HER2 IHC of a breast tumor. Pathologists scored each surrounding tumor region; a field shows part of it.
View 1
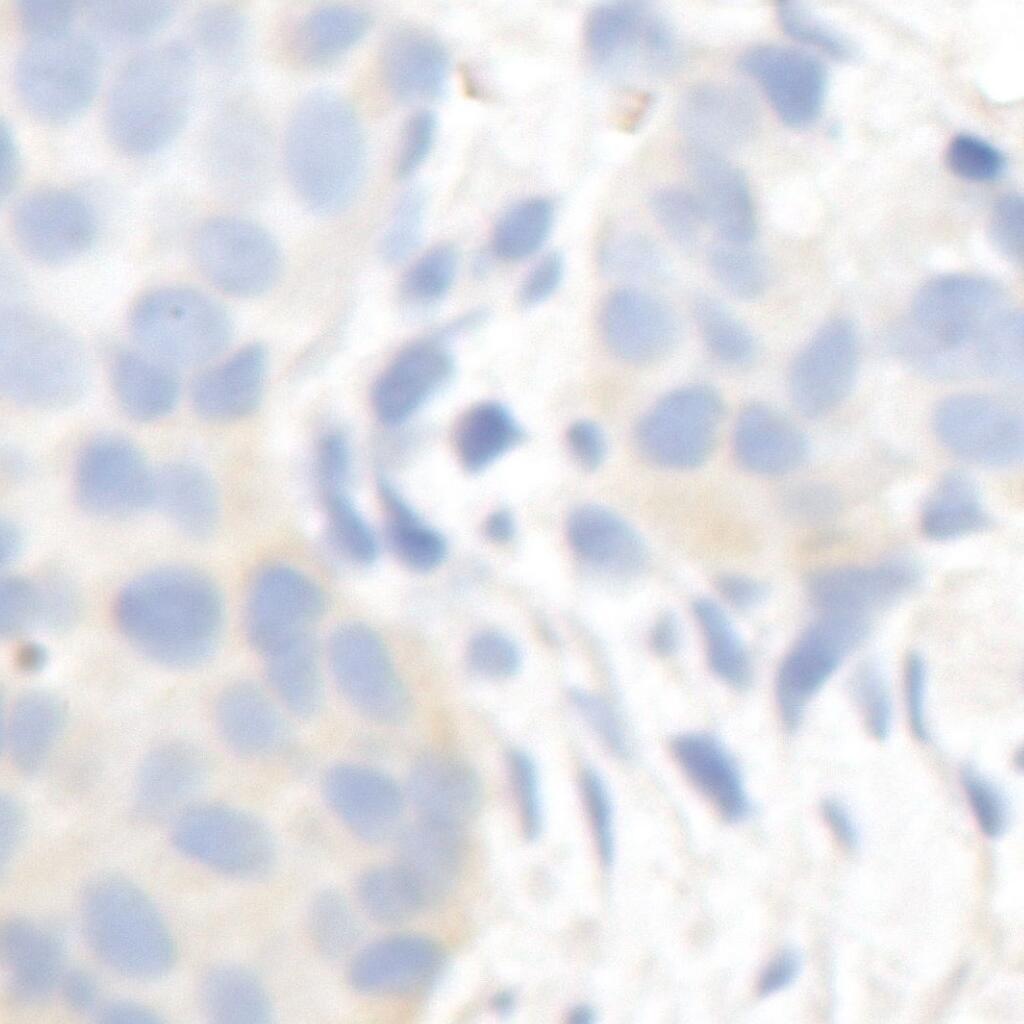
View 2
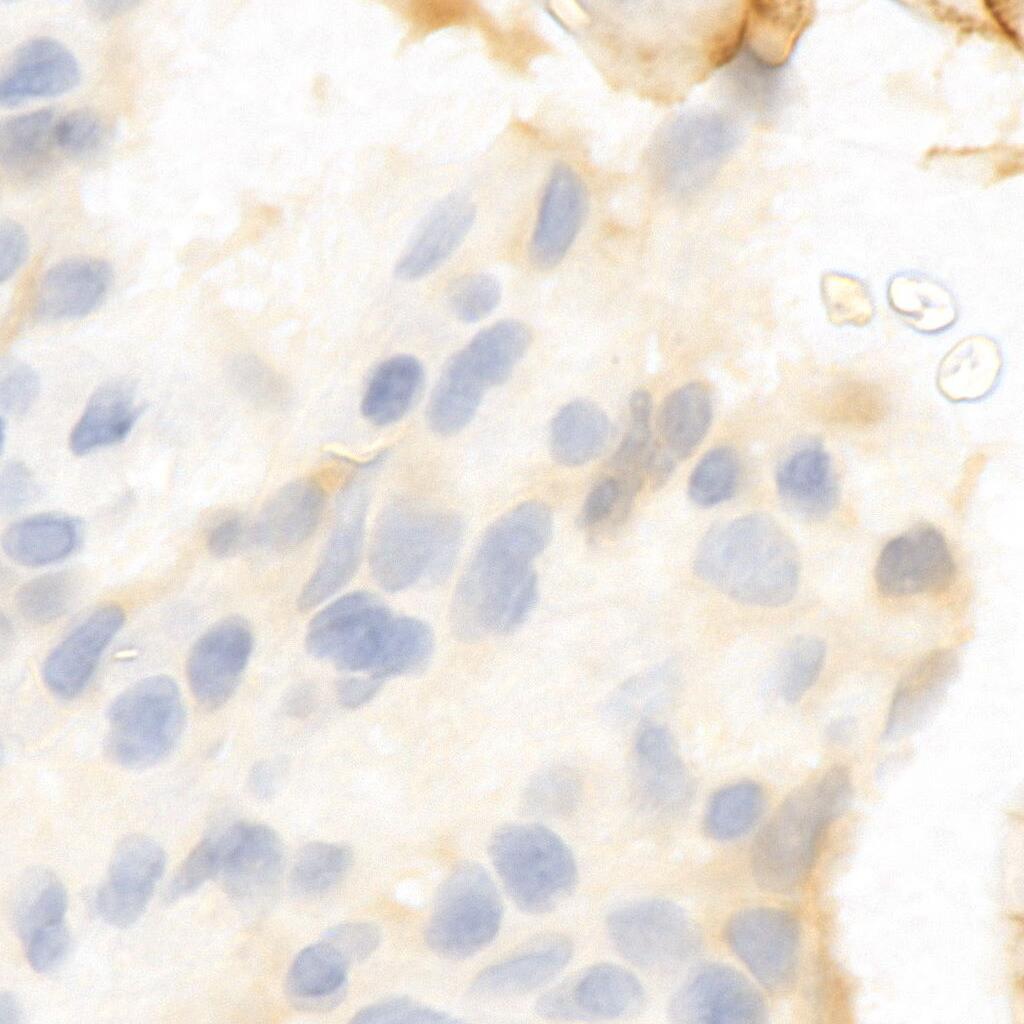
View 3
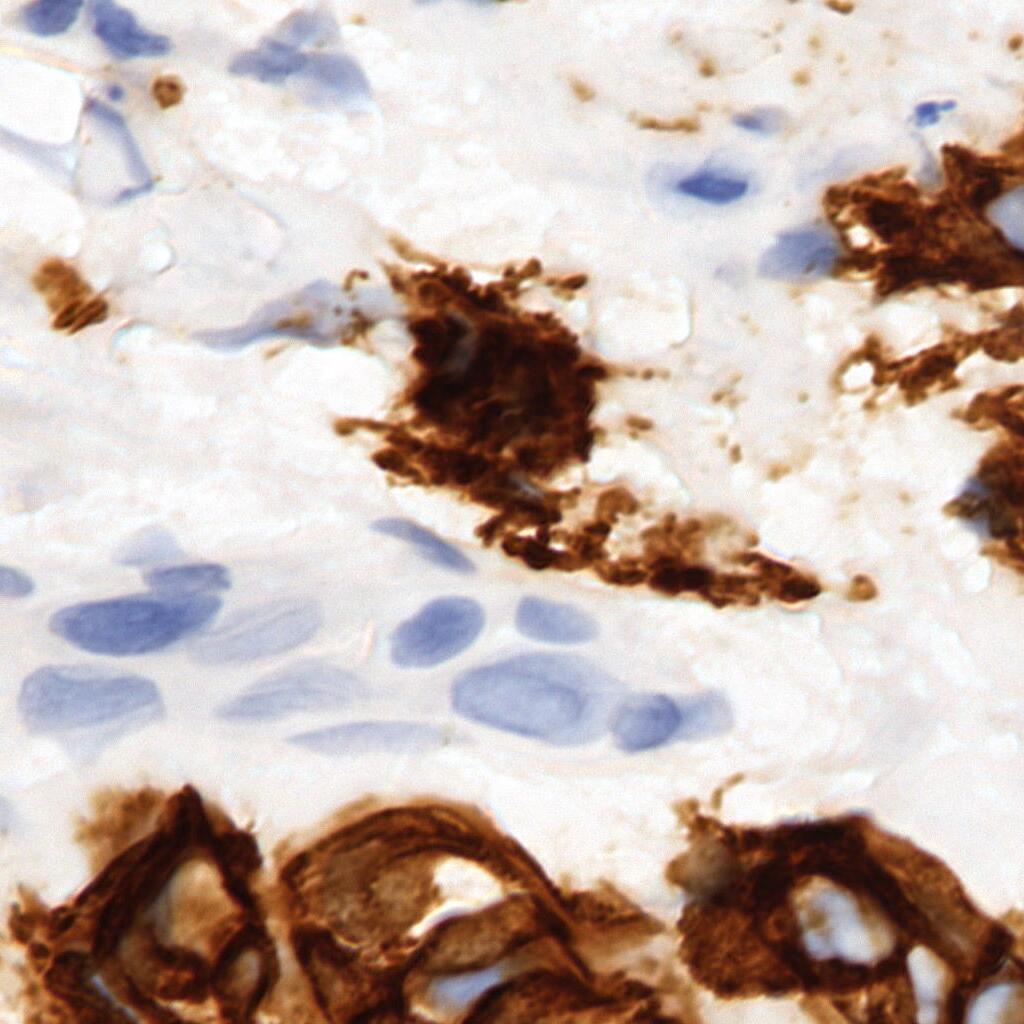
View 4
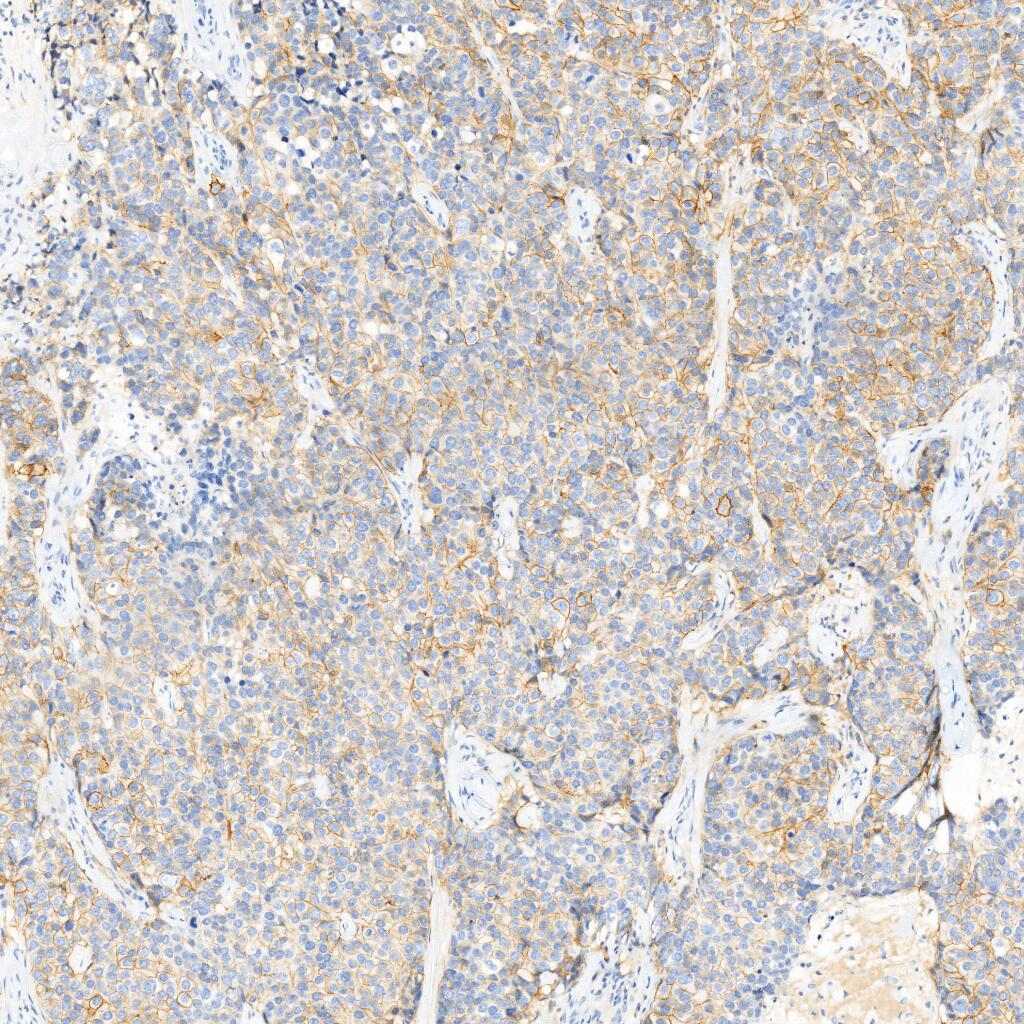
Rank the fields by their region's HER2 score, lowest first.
View 1 (0), View 2 (1+), View 4 (2+), View 3 (3+).
View 1: negative.
View 2: negative.
View 3: positive.
View 4: equivocal.